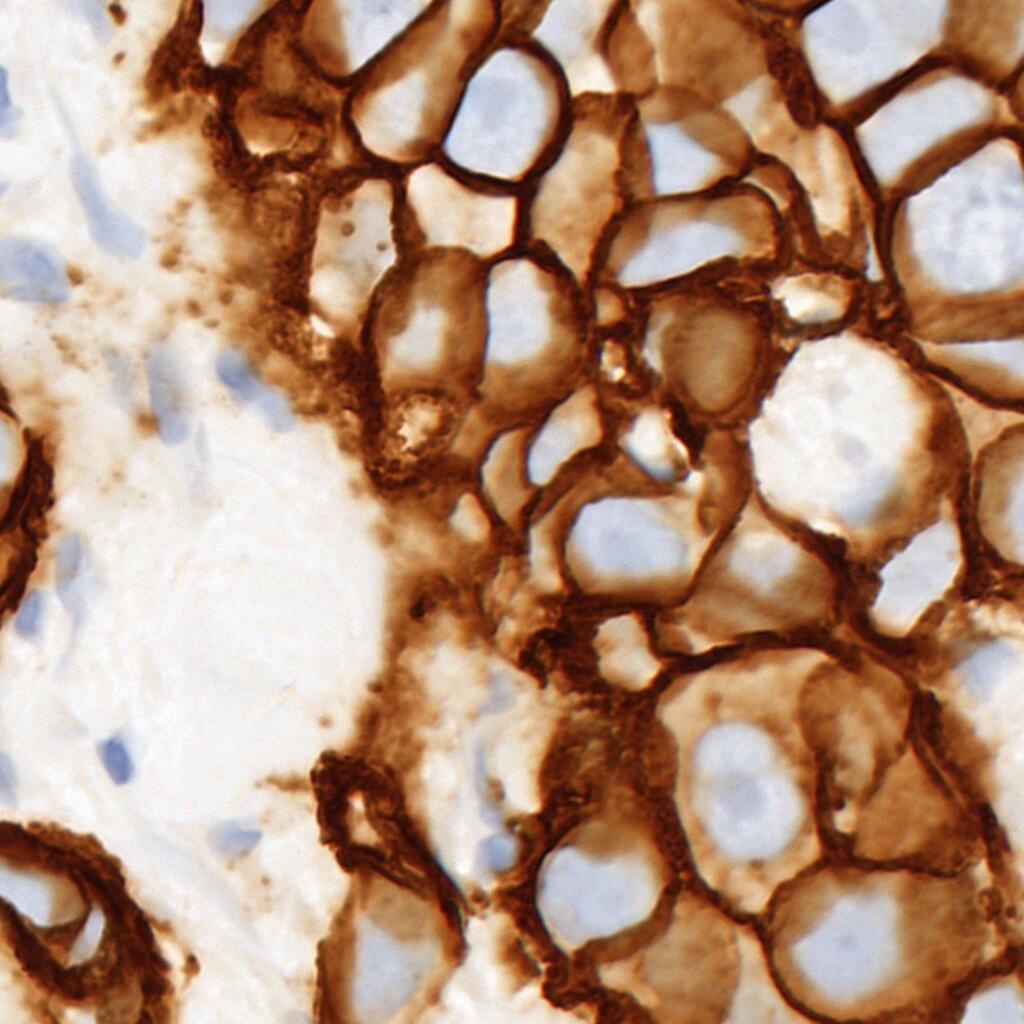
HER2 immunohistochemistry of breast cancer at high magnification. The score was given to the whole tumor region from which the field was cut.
Region's HER2 IHC score: 3+
Interpretation: positive